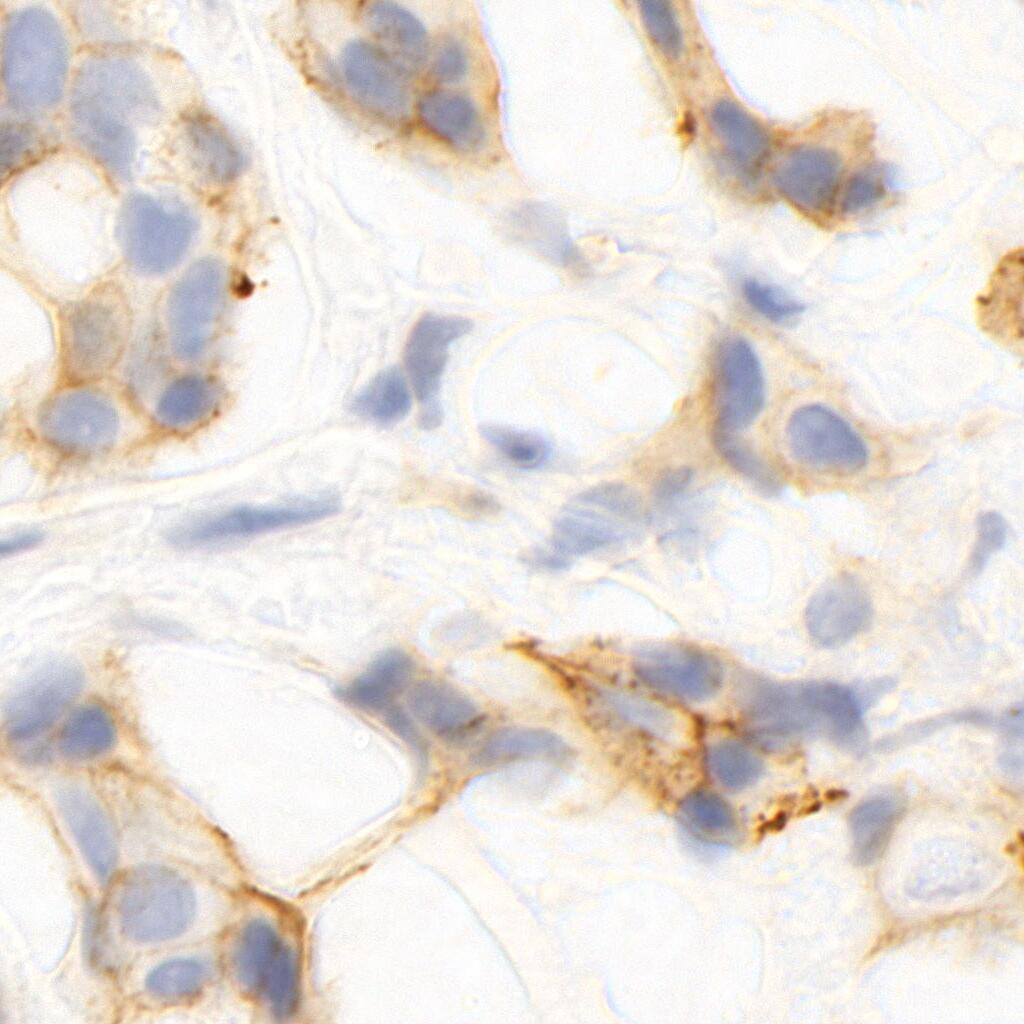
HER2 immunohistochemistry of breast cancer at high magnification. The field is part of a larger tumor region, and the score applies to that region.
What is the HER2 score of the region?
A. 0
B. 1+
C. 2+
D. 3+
B. 1+